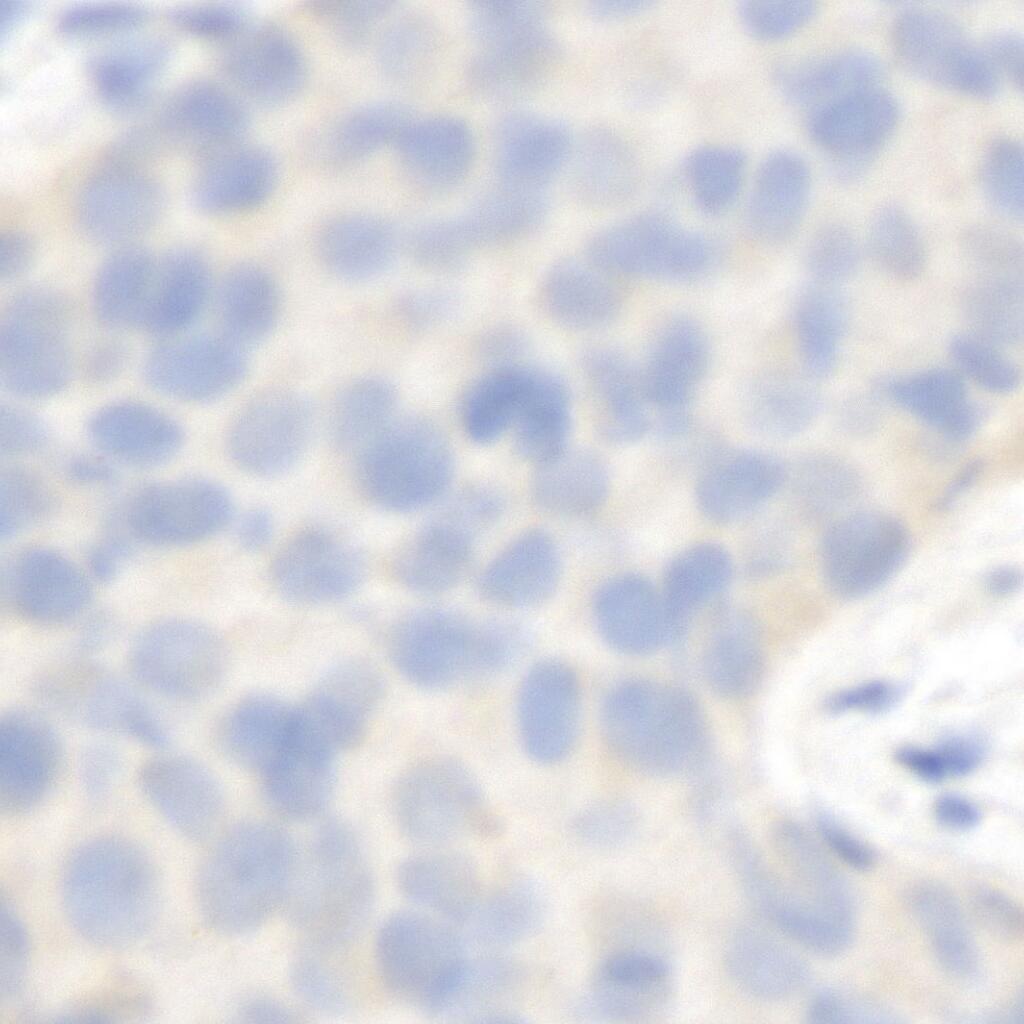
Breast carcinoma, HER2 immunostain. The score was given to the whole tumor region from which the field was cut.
Region's HER2 IHC score: 0
Interpretation: negative